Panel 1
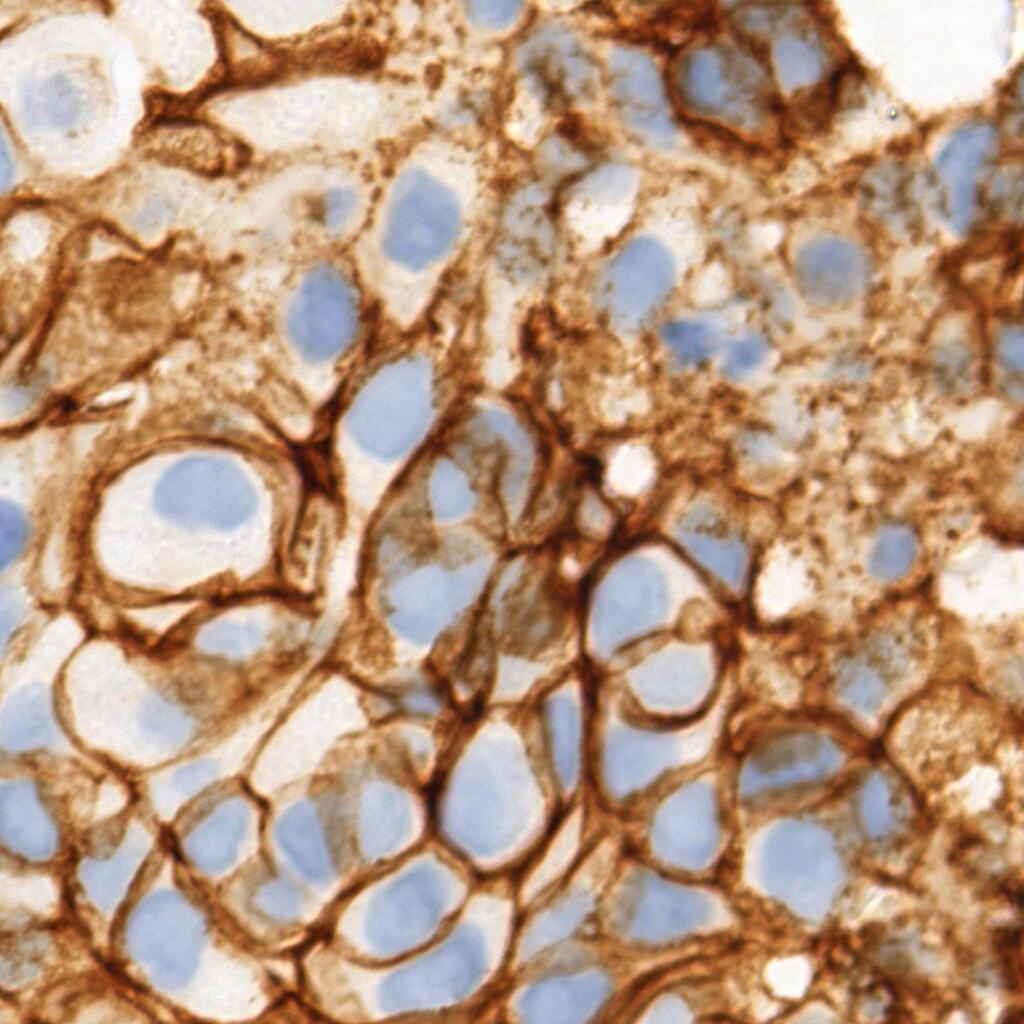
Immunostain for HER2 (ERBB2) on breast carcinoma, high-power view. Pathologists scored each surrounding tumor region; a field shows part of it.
IHC score of the tumor region: 3+ (positive).
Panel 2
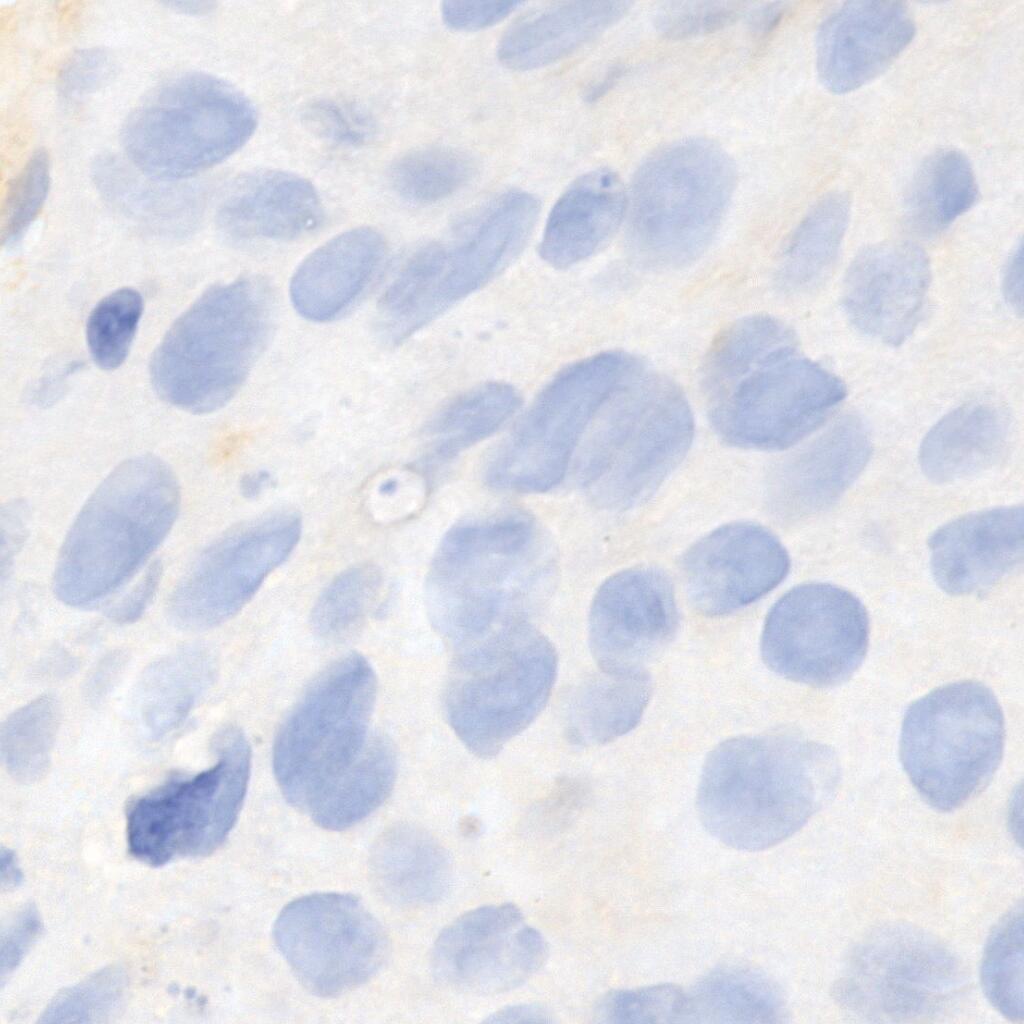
The region is negative for HER2 by immunohistochemistry (score 0).
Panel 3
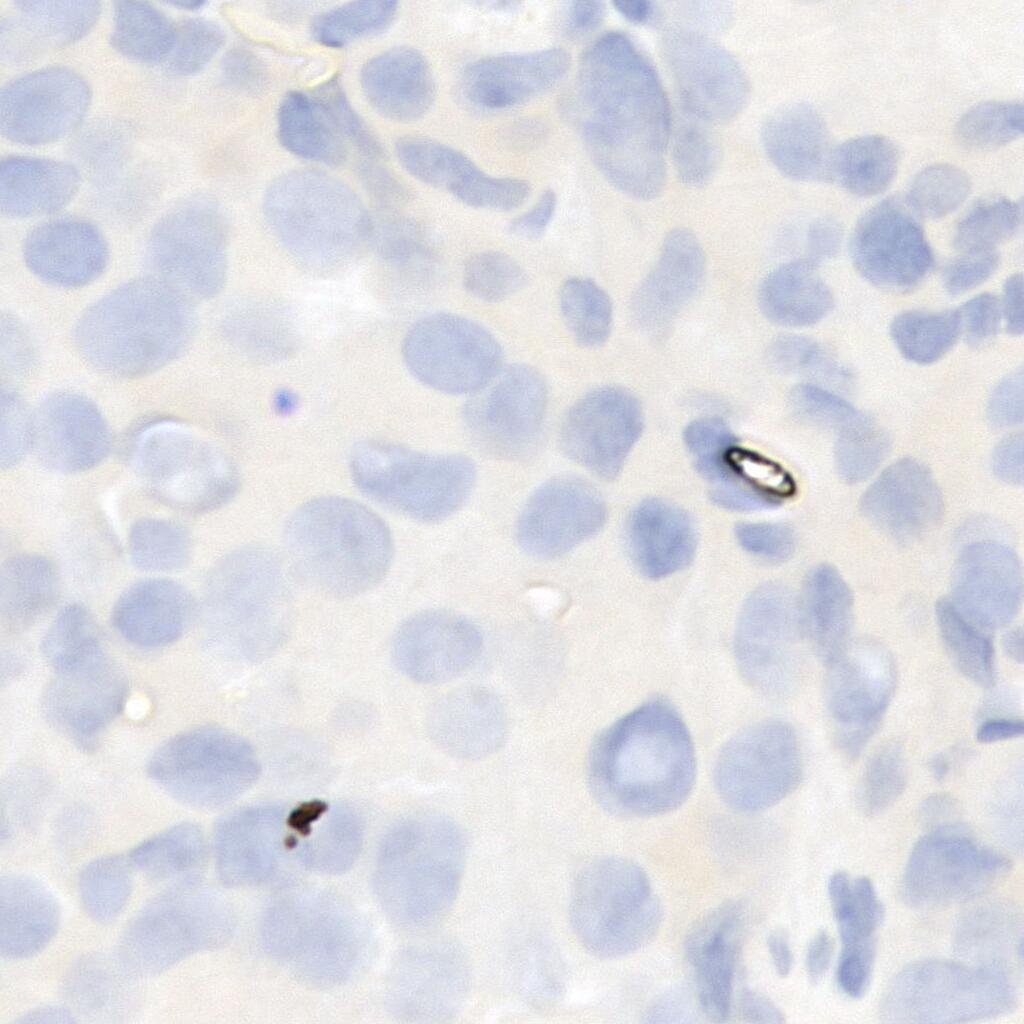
The region scores 0, which is negative.
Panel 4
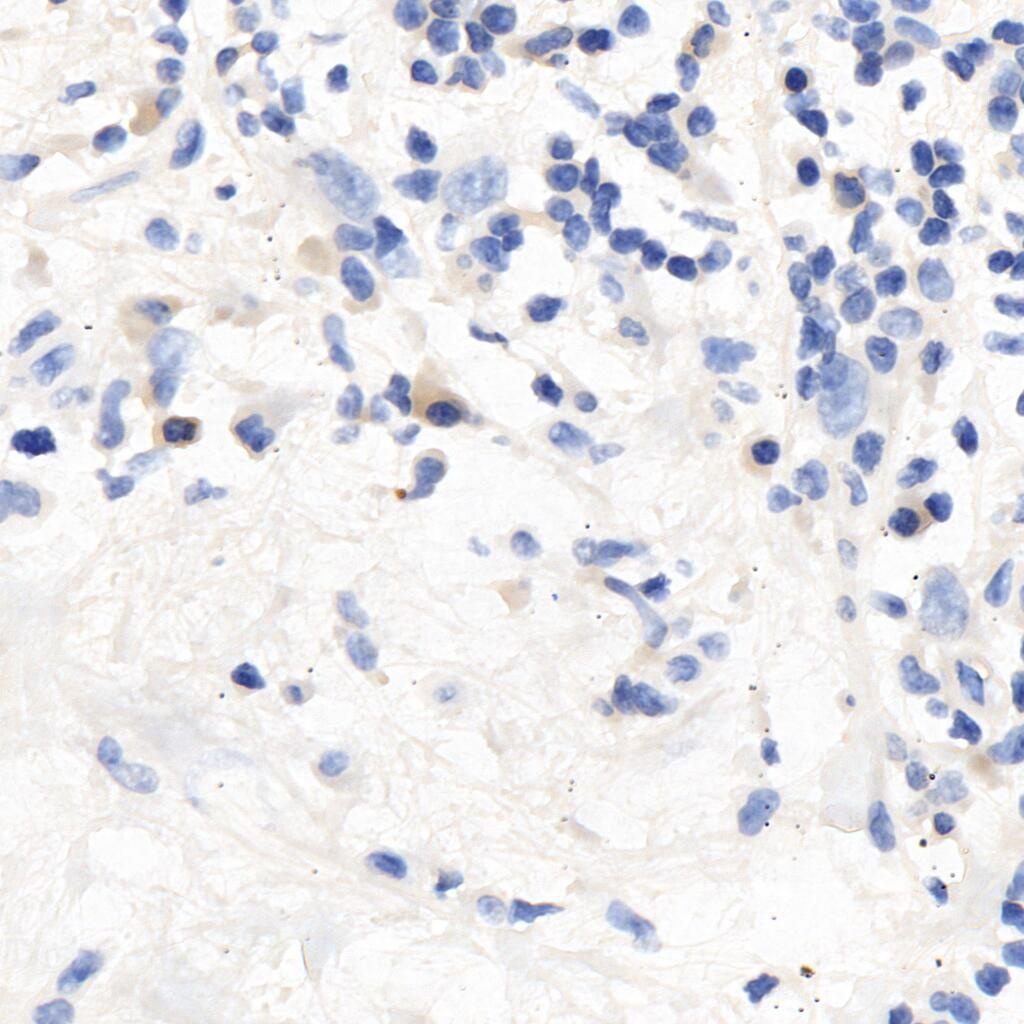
HER2 score of the region: 0, negative.